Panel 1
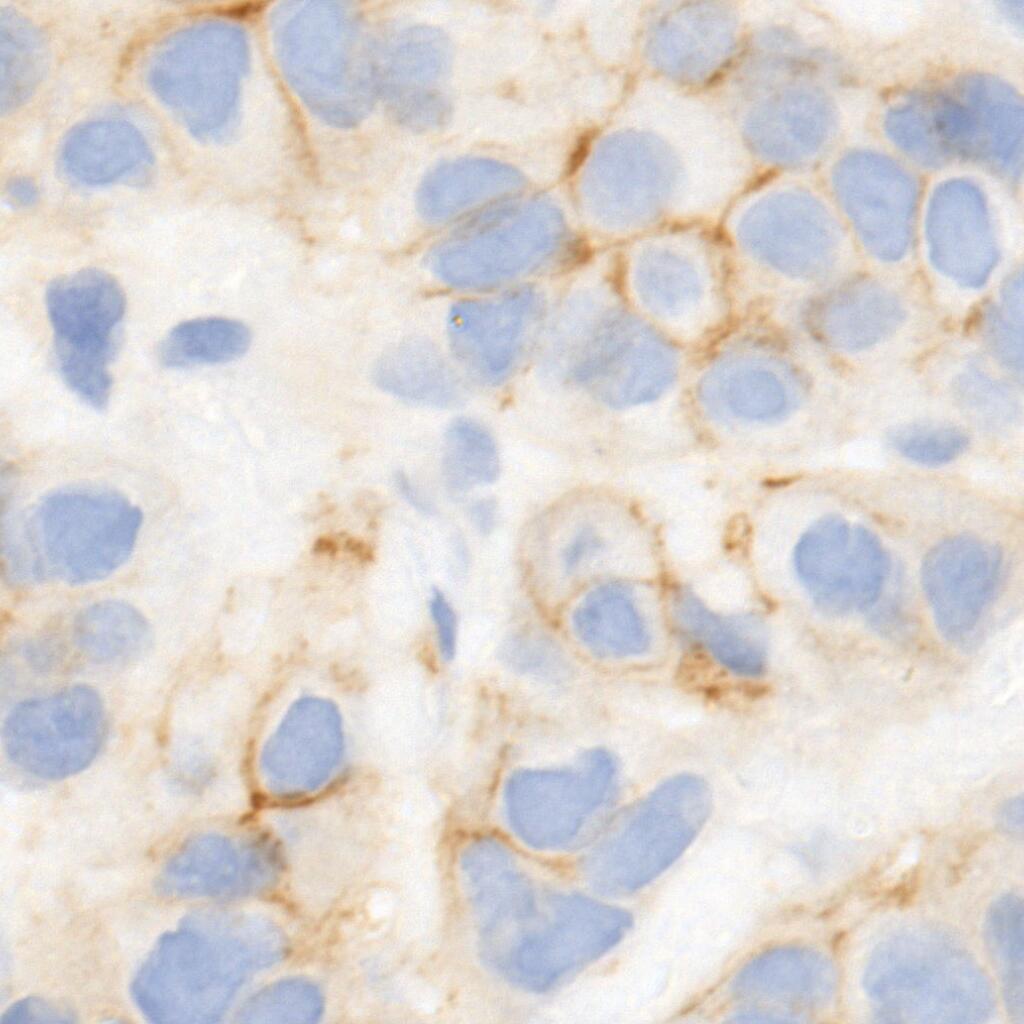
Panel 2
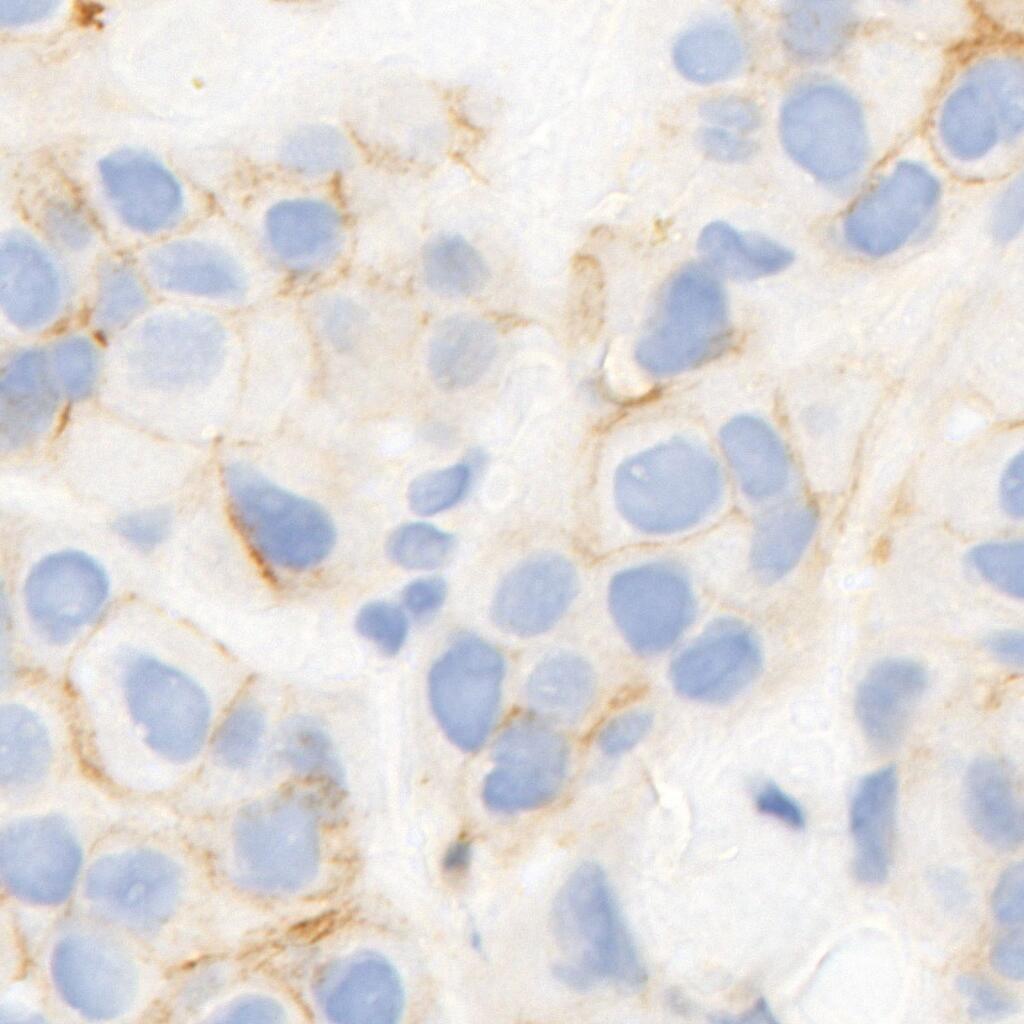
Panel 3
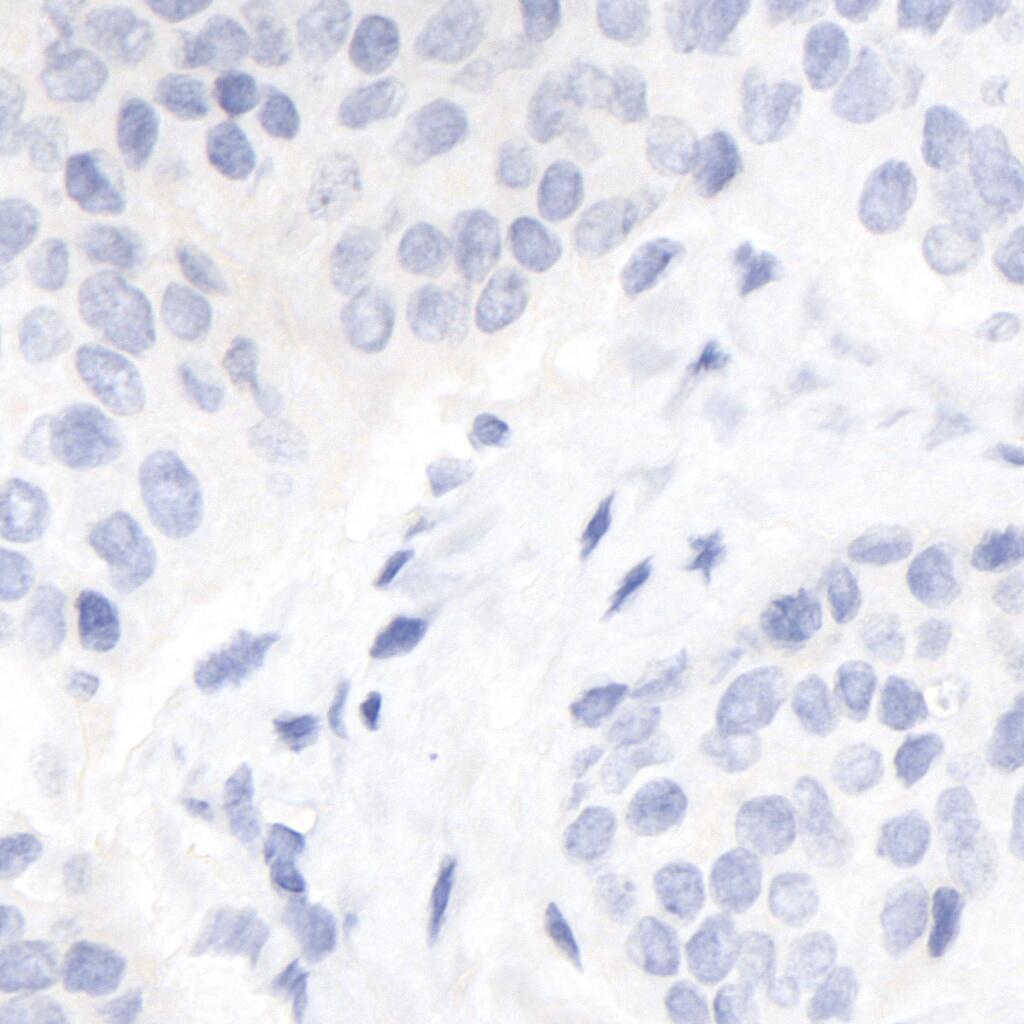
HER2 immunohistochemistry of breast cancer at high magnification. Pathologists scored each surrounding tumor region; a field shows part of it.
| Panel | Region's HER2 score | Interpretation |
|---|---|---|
| 1 | 1+ | negative |
| 2 | 1+ | negative |
| 3 | 0 | negative |